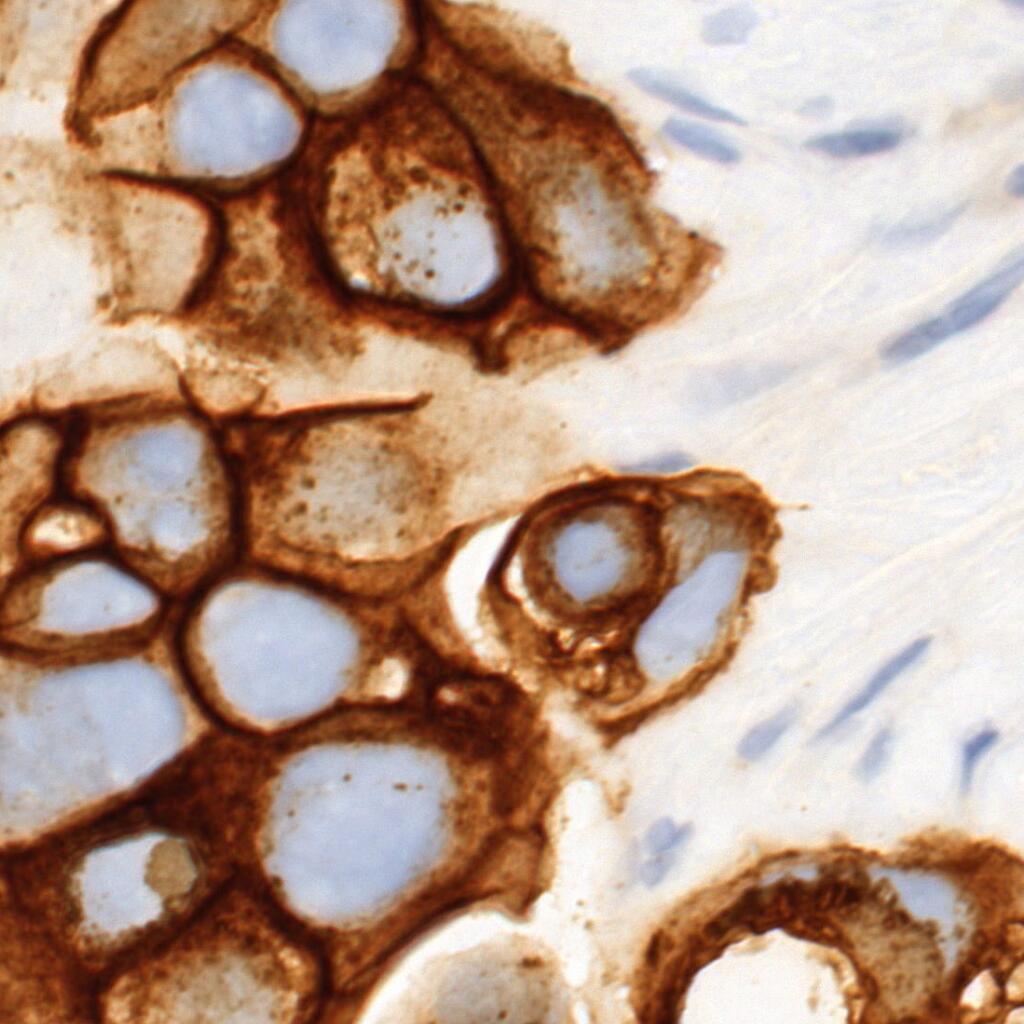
HER2 IHC of a breast tumor.
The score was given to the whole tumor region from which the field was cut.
Region's HER2 IHC score: 3+, positive. This score means strong, complete circumferential membrane staining in more than 10% of tumor cells.